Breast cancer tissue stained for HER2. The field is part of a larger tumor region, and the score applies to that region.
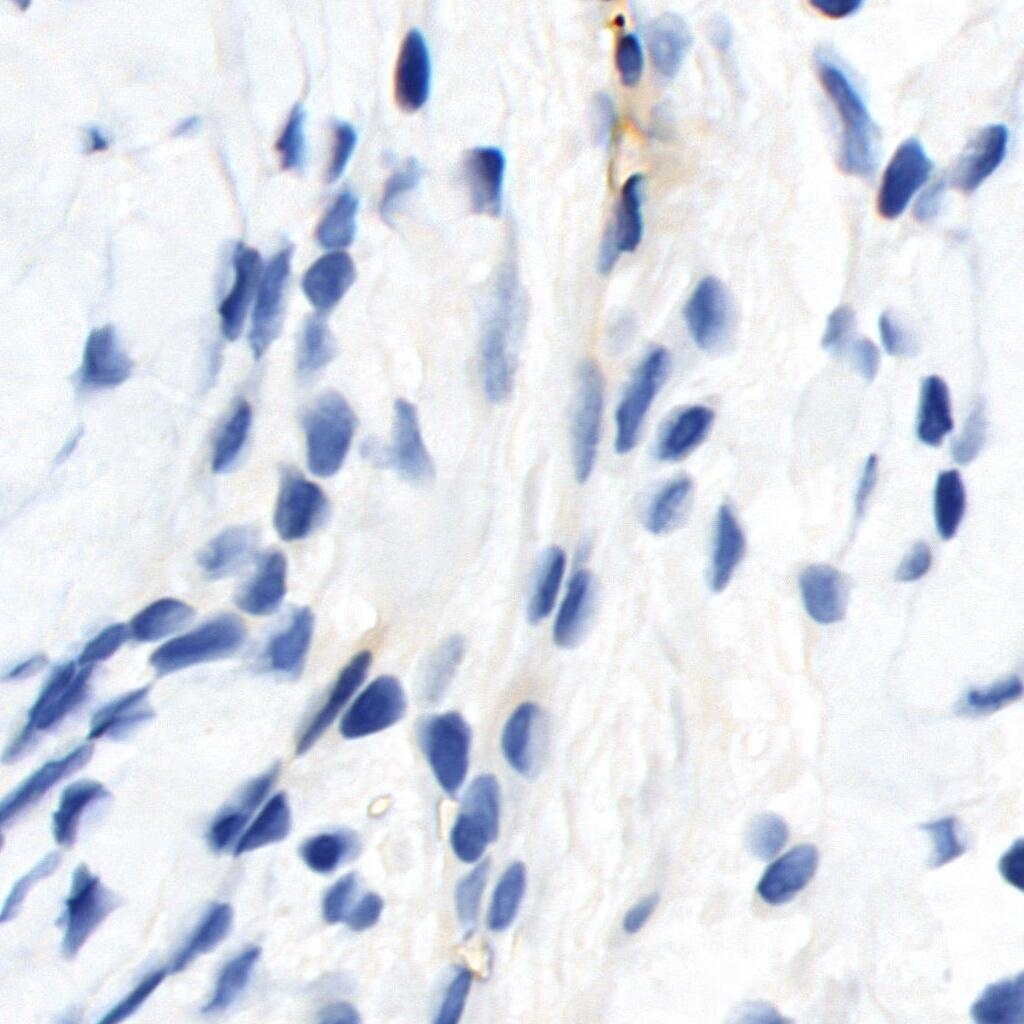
IHC score of the tumor region: 0 (negative).